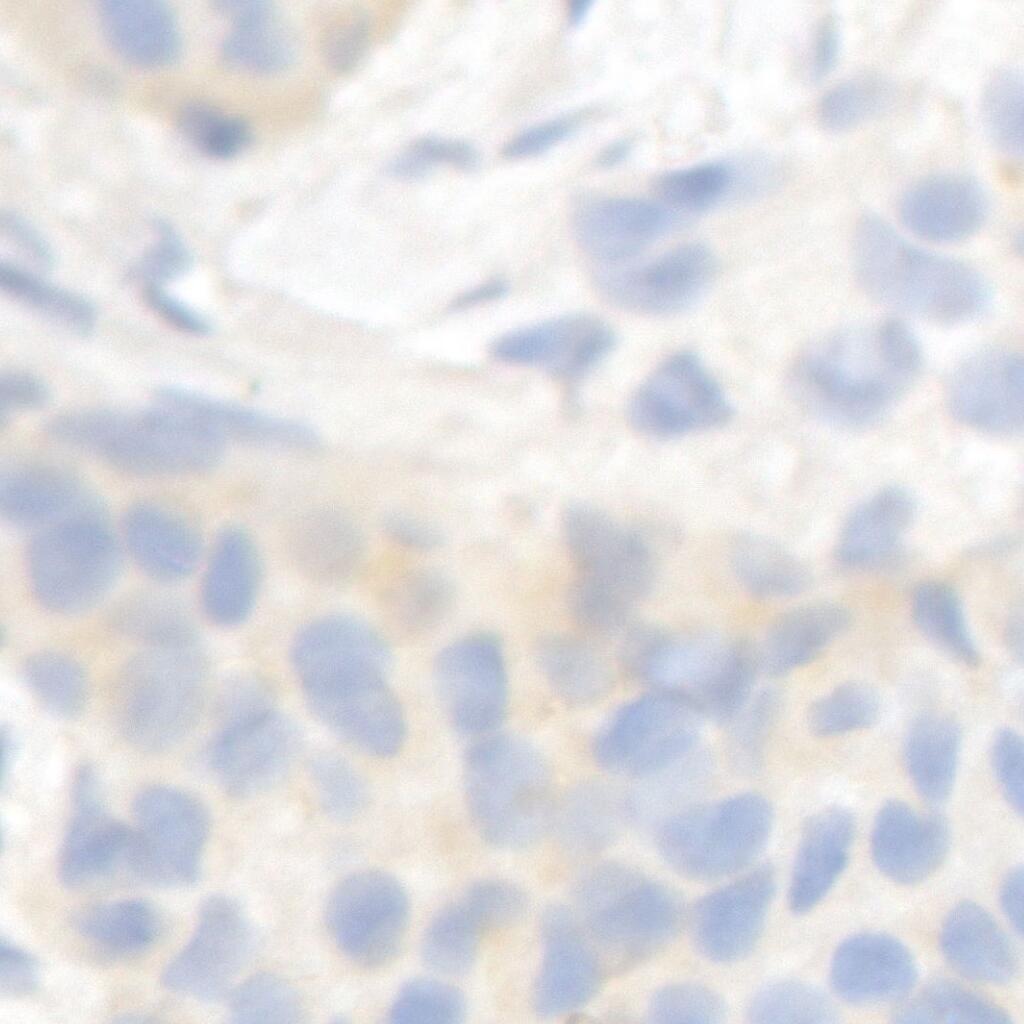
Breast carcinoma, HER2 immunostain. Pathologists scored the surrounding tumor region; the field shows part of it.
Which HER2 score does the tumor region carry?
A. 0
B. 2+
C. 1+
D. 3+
A. 0